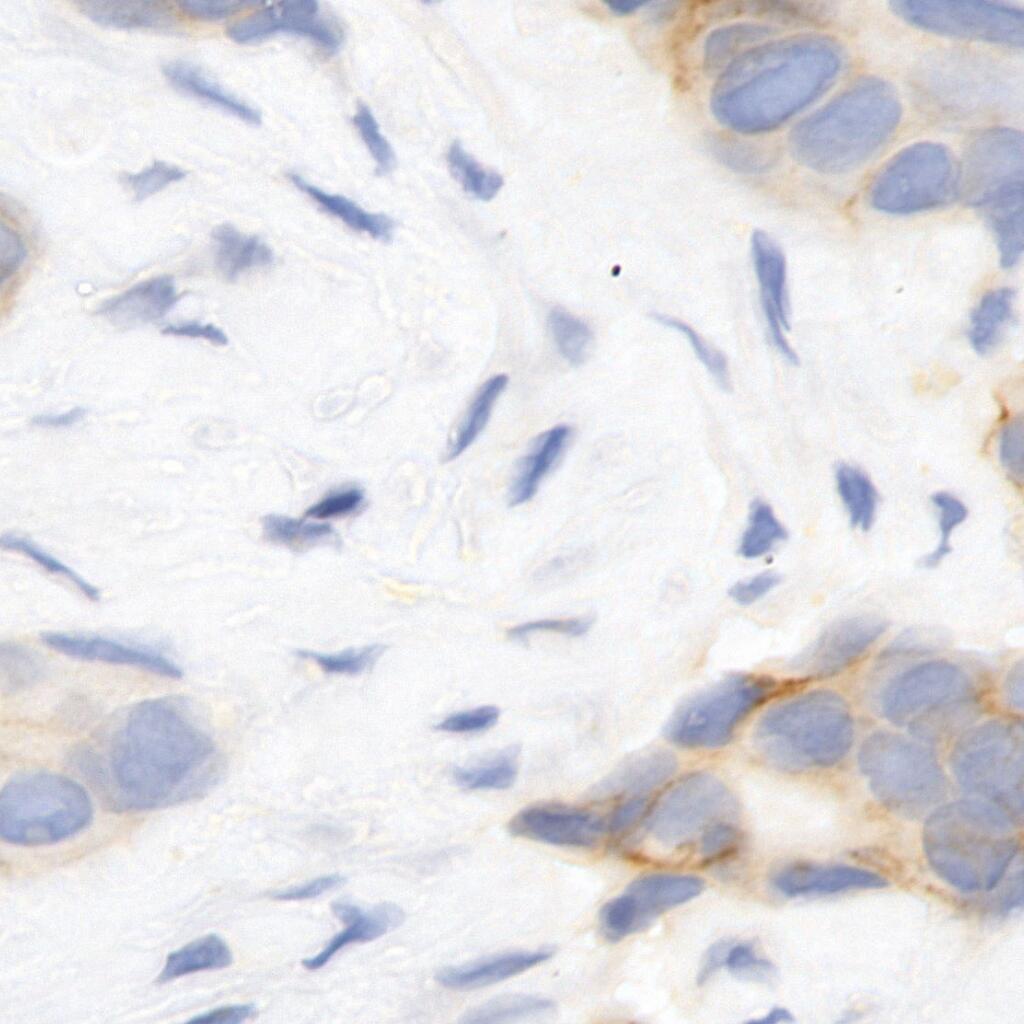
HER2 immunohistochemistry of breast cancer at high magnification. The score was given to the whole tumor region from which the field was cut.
IHC score of the tumor region: 1+
Interpretation: negative